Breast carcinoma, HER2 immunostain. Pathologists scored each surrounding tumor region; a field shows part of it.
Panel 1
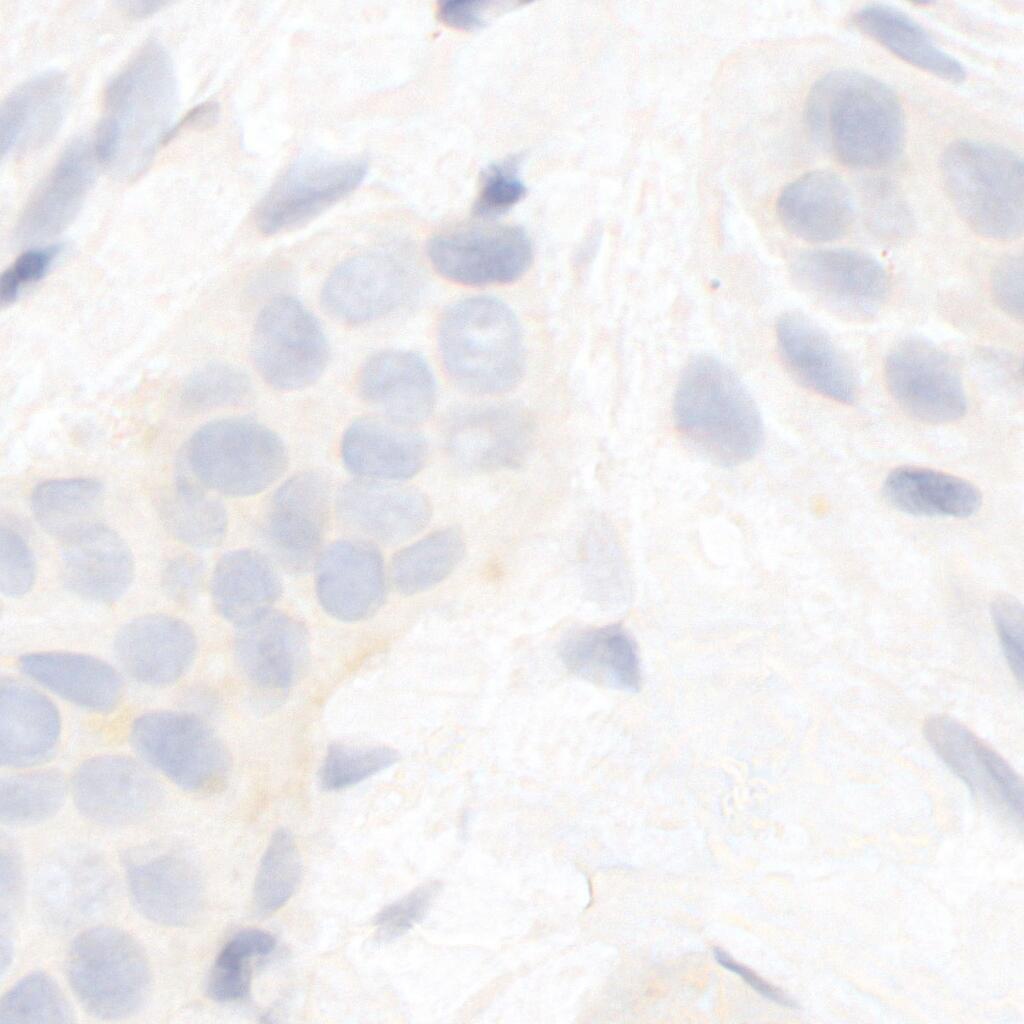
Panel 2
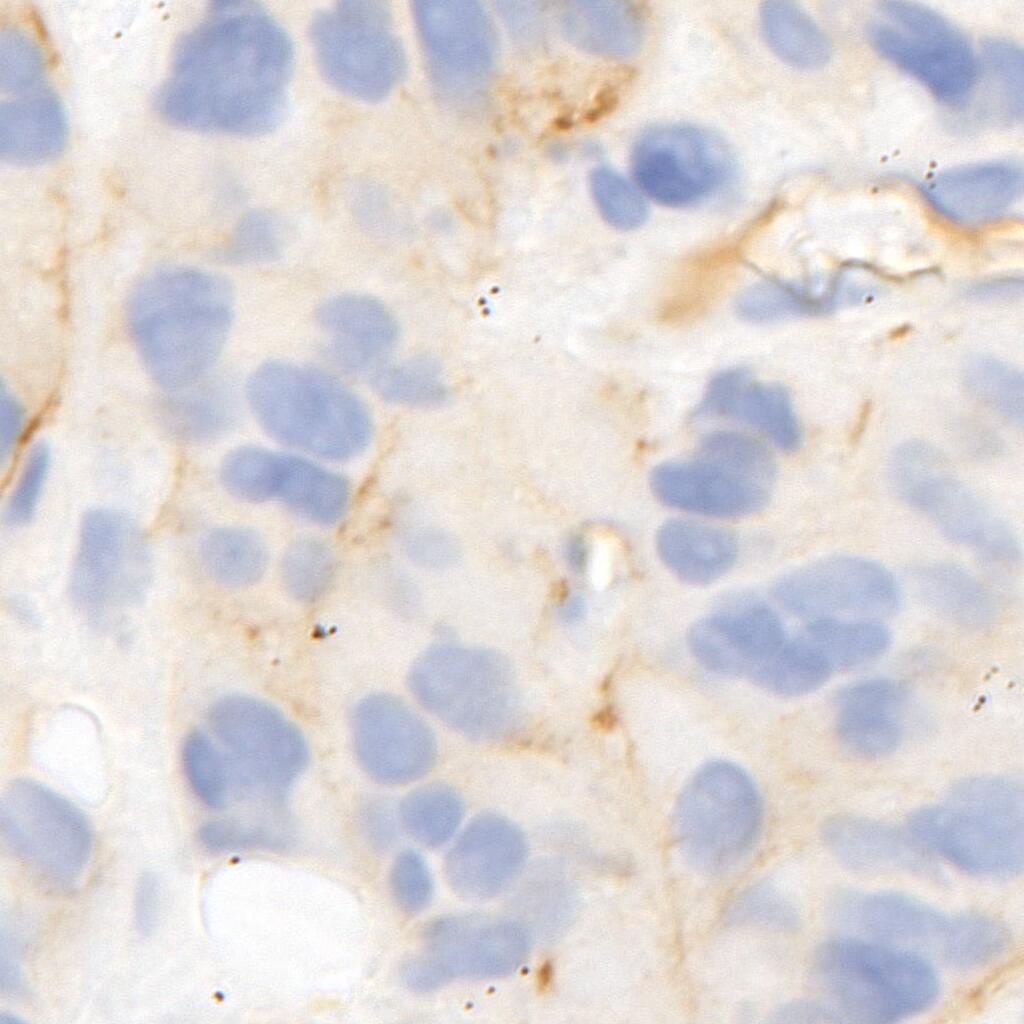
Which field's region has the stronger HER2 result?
The region of Panel 2 (1+) scores higher than the region of Panel 1 (0).
Panel 1: negative.
Panel 2: negative.